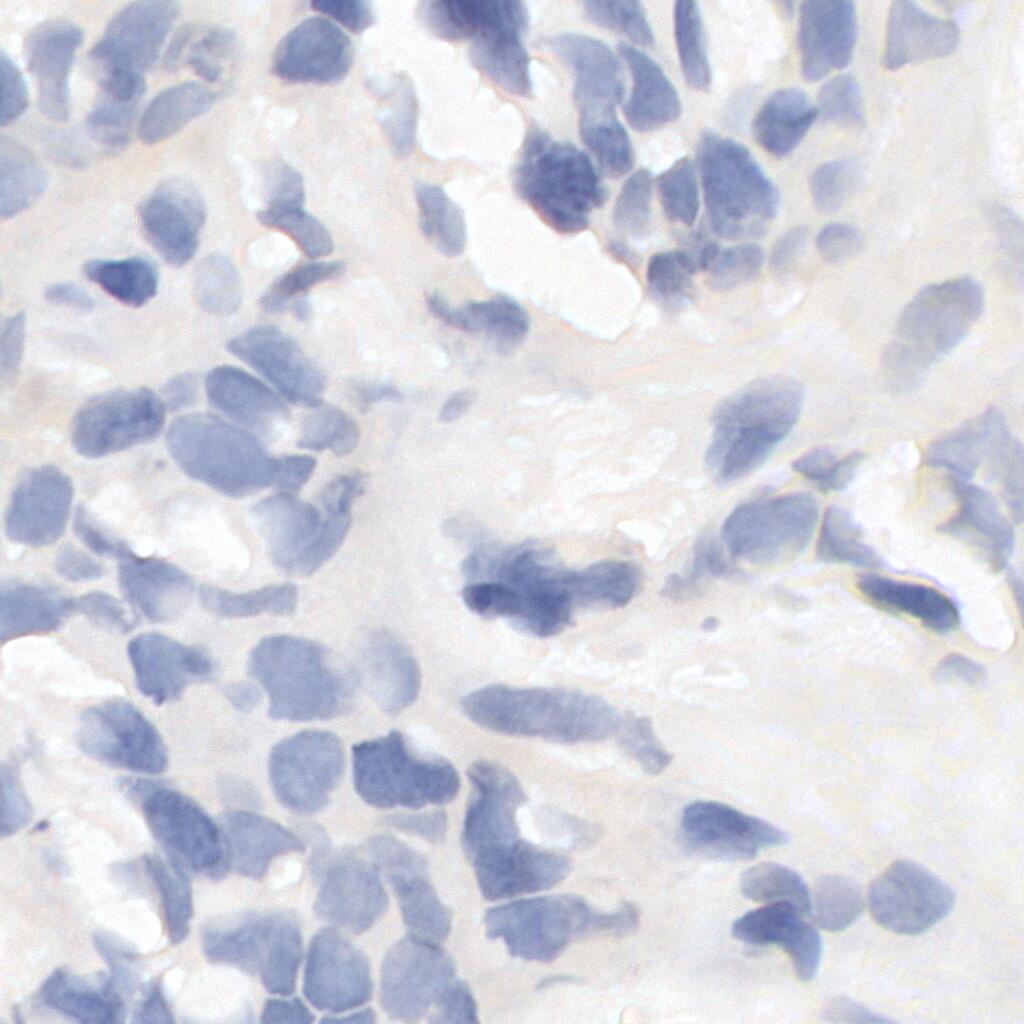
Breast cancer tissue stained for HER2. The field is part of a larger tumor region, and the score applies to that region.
HER2 score of the region: 0 (negative).